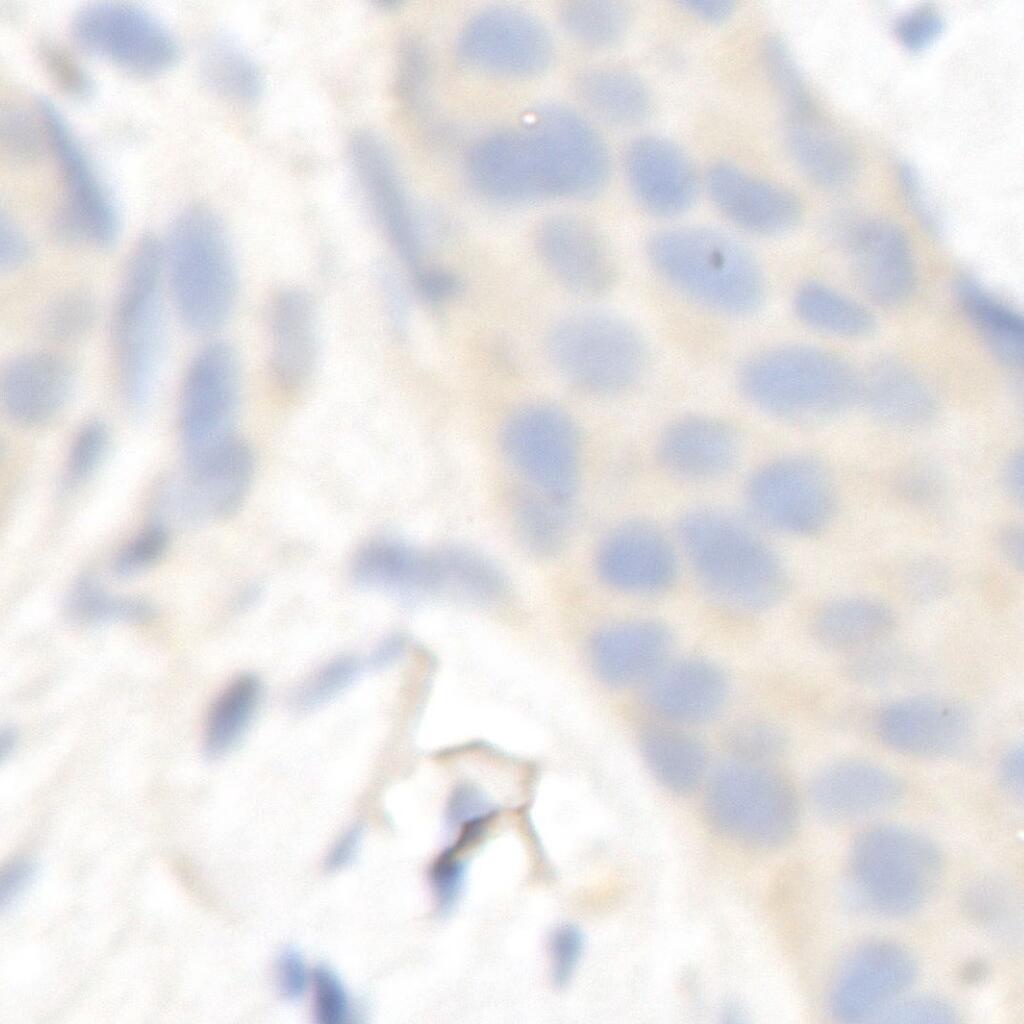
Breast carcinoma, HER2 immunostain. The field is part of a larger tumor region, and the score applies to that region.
The region is negative for HER2 by immunohistochemistry (score 0).